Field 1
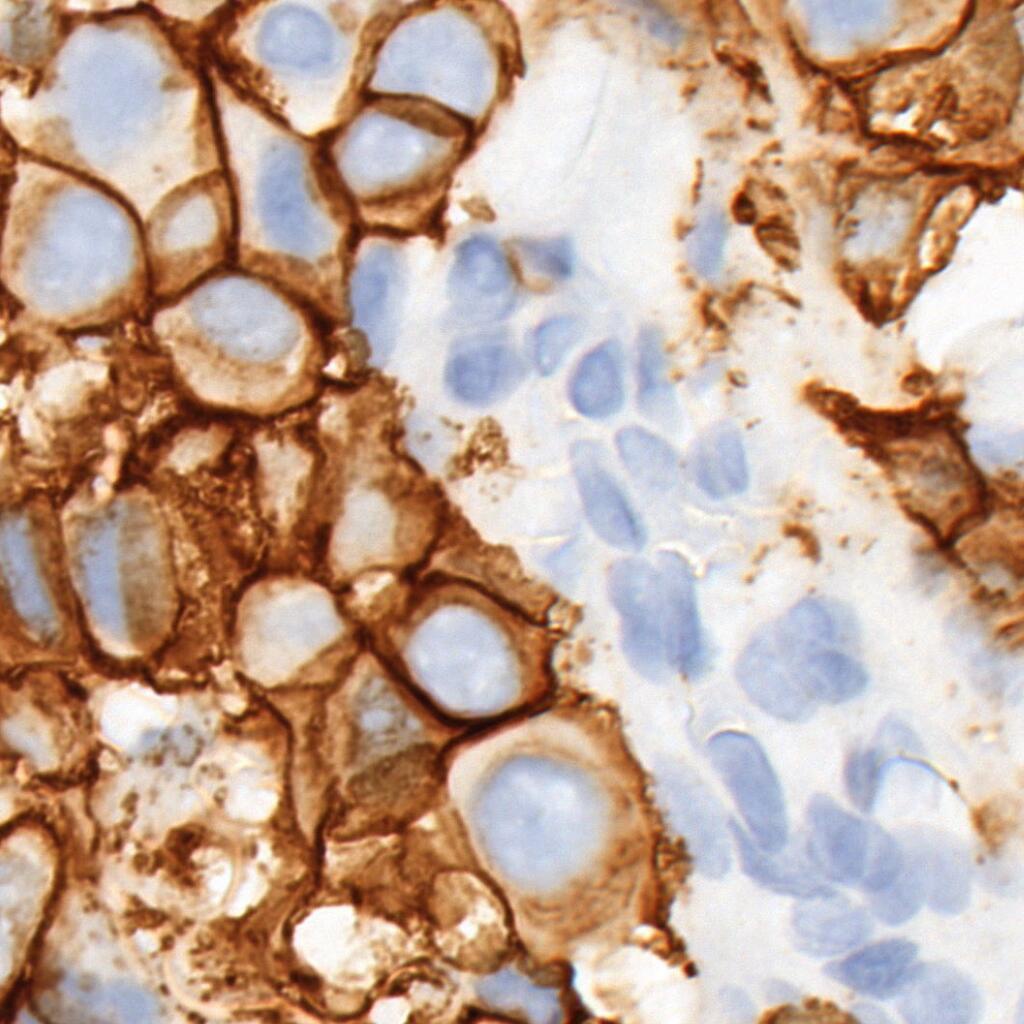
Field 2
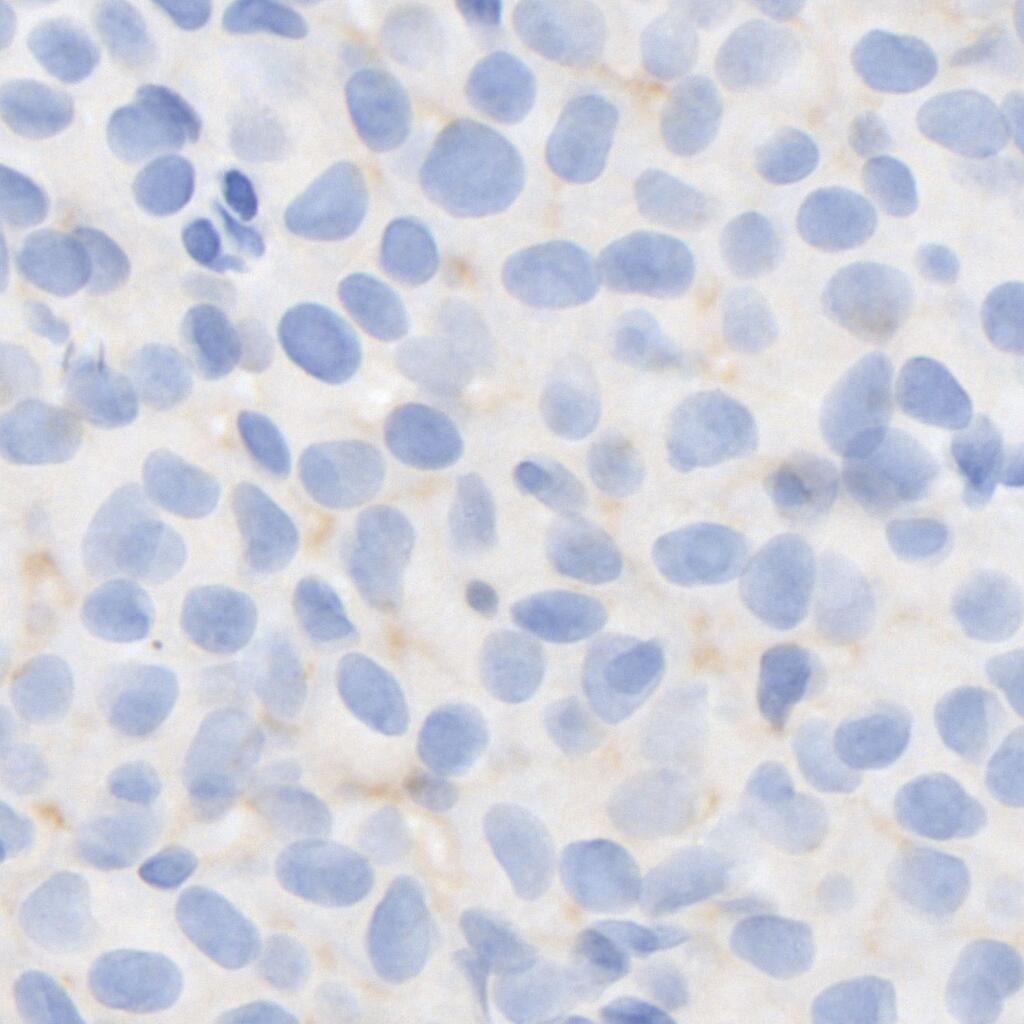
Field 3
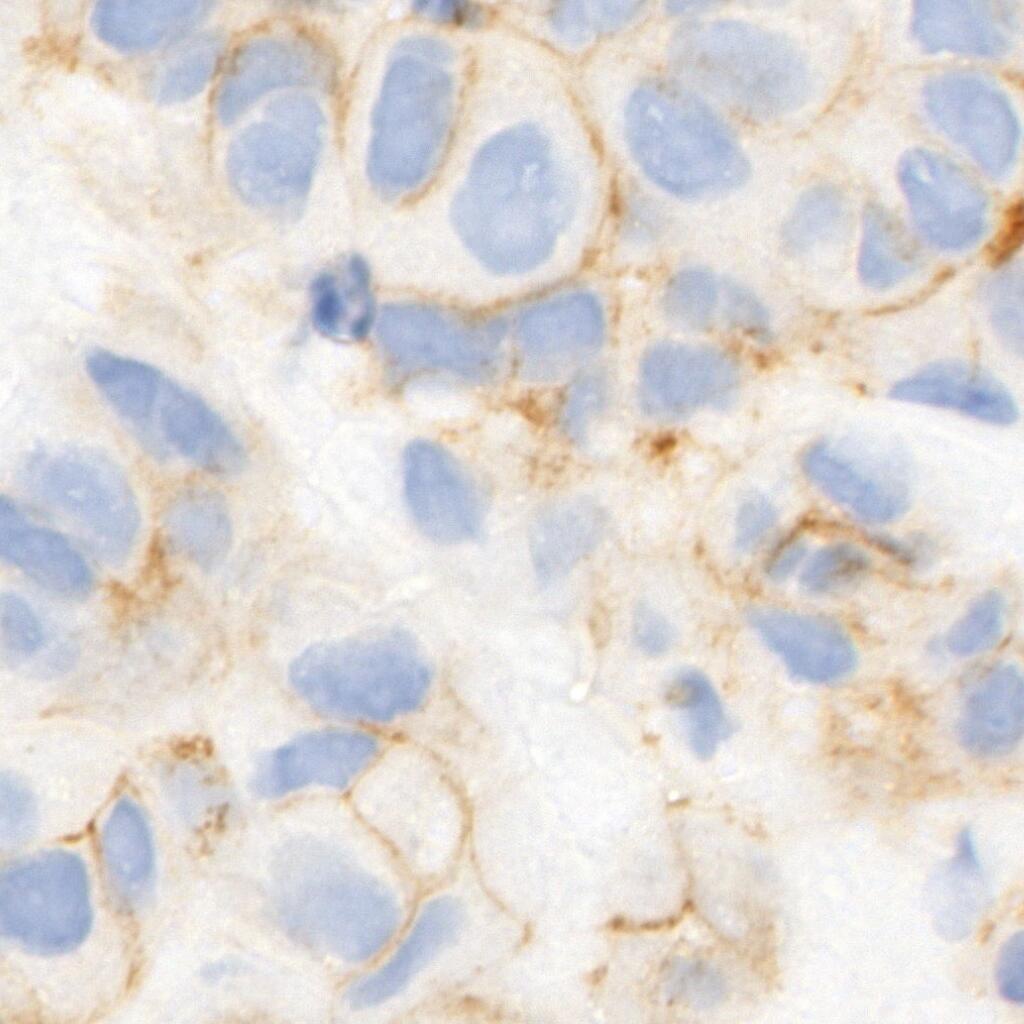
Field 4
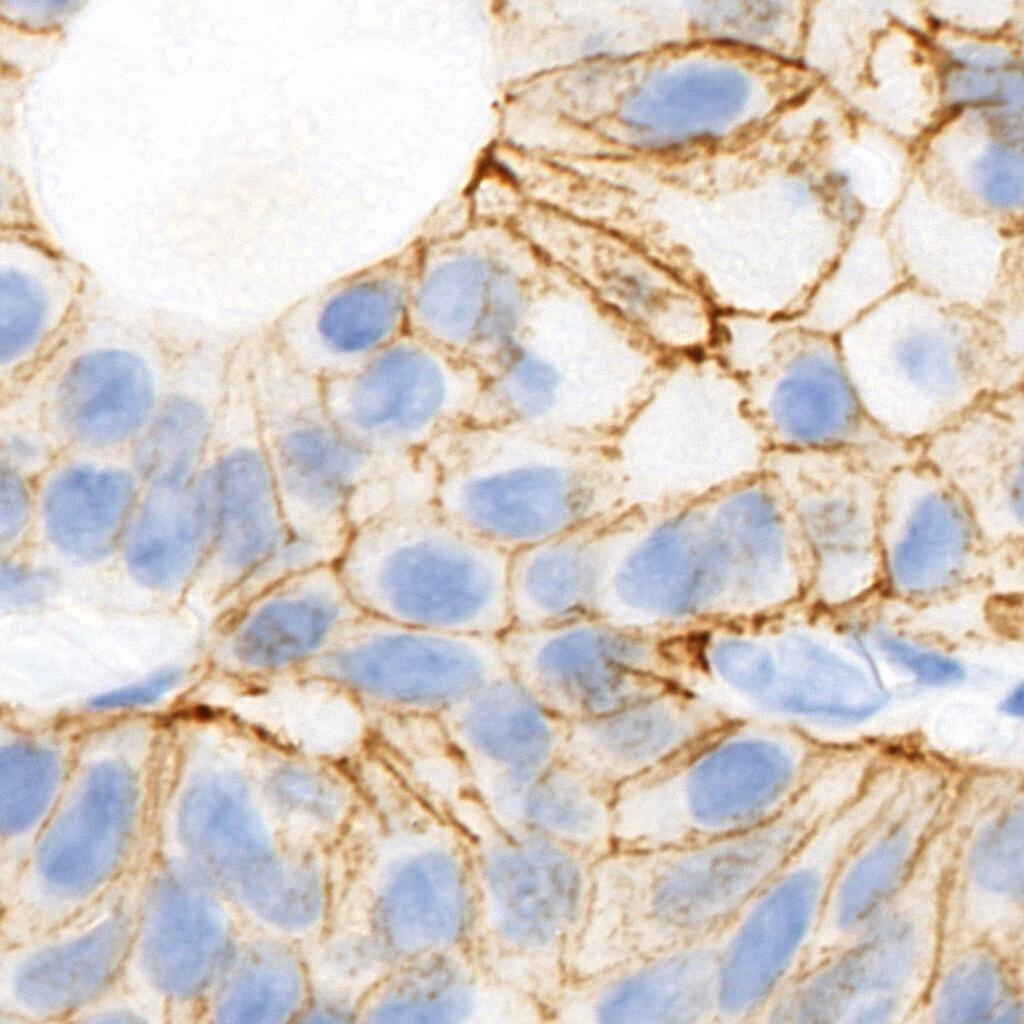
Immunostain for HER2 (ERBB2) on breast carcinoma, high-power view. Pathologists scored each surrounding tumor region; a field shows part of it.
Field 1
IHC score of the tumor region: 3+
Interpretation: positive
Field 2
Region's HER2 IHC score: 0
Interpretation: negative
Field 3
Region's HER2 IHC score: 1+
Interpretation: negative
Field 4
IHC score of the tumor region: 2+
Interpretation: equivocal